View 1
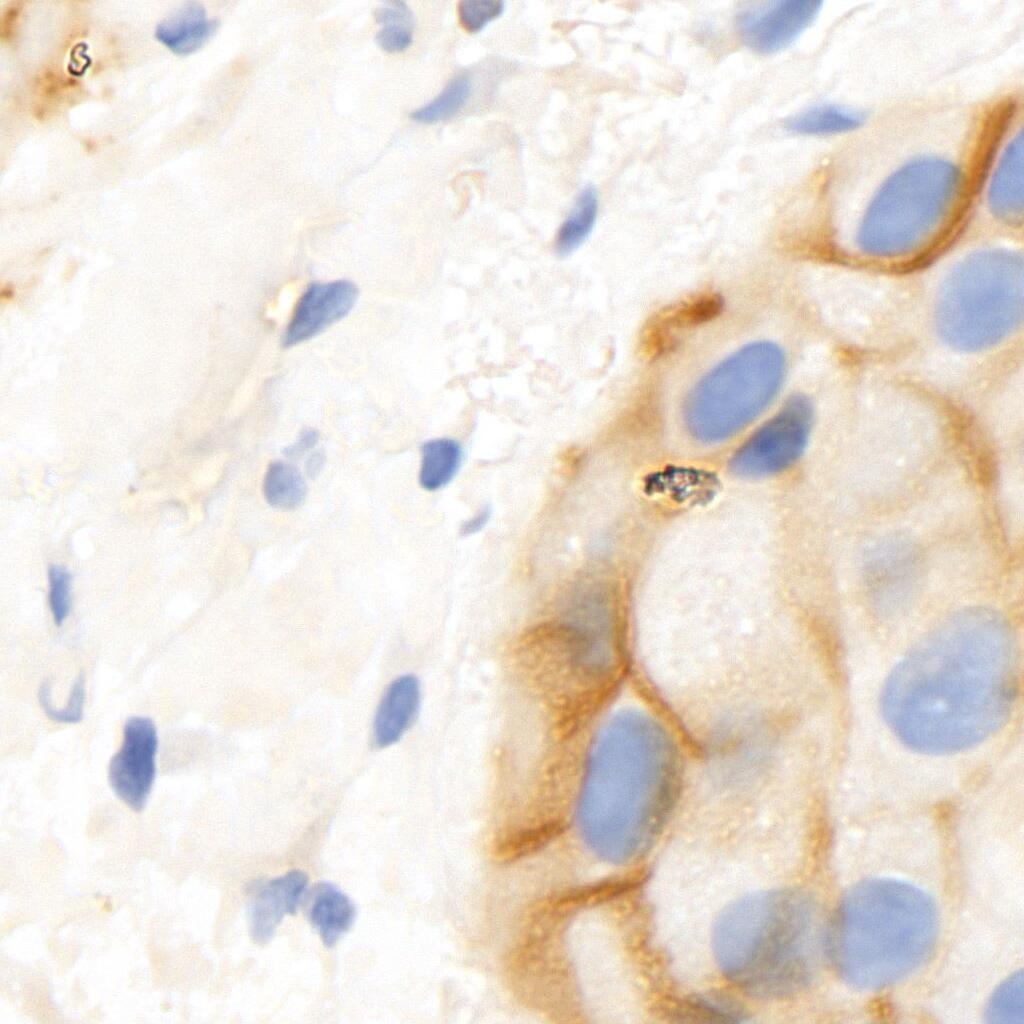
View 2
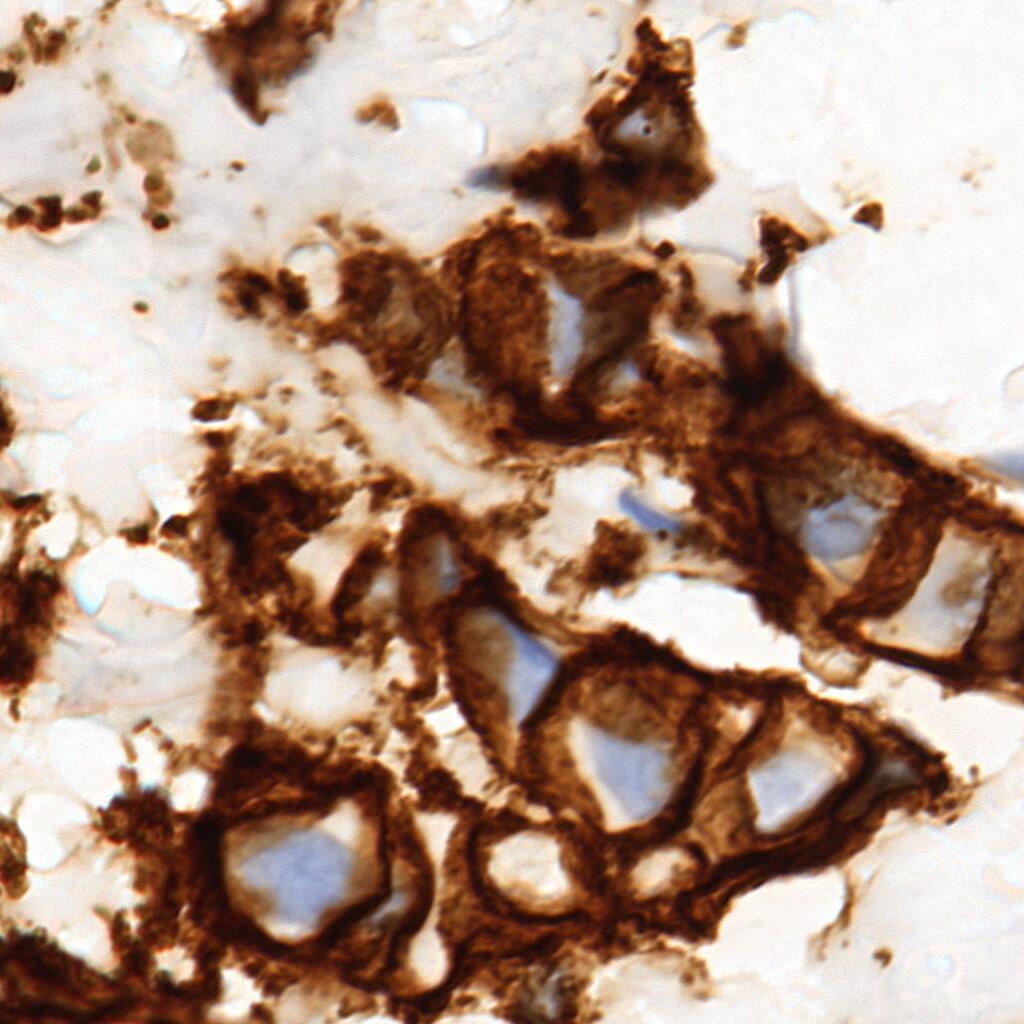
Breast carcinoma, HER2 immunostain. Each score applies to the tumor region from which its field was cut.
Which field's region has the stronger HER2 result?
The region of View 2 (3+) scores higher than the region of View 1 (2+).
View 1: equivocal.
View 2: positive.